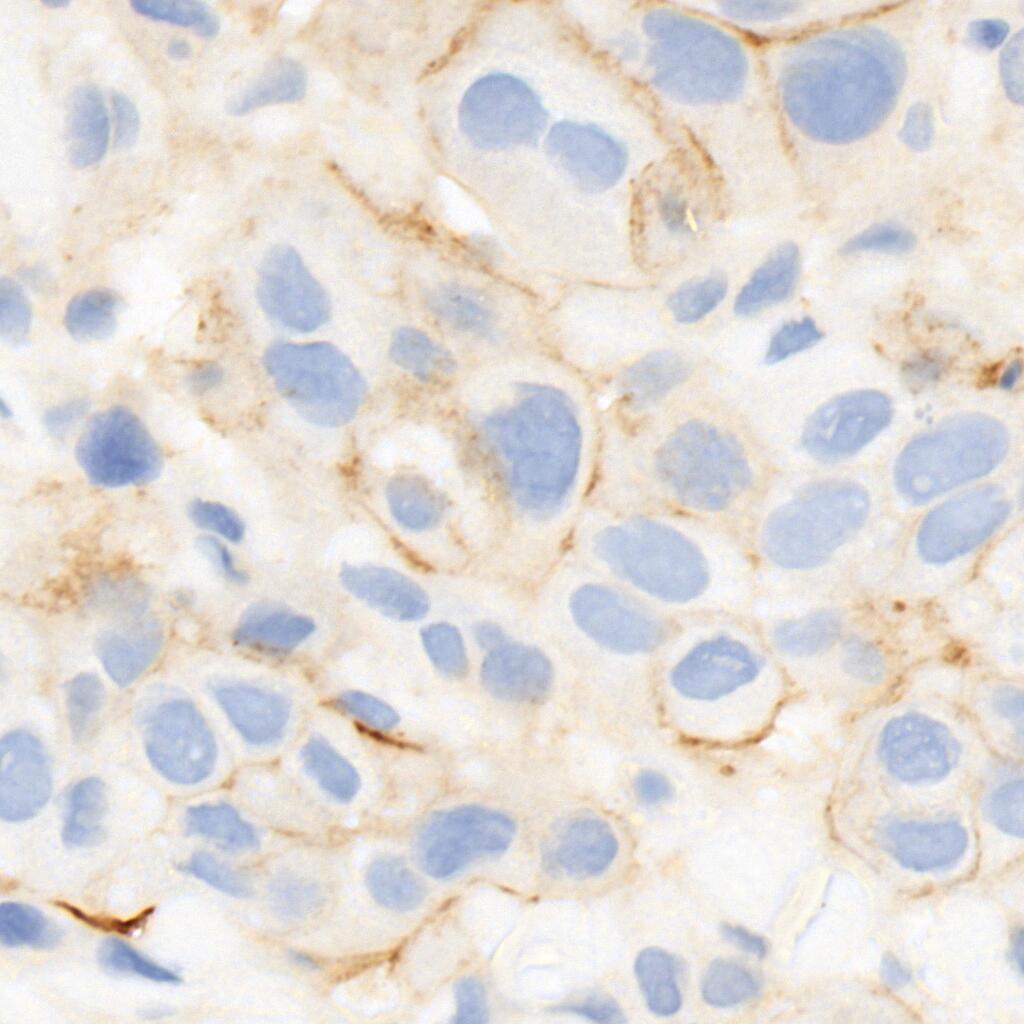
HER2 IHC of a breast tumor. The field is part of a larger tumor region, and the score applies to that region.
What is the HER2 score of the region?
The region is negative for HER2 by immunohistochemistry (score 1+).